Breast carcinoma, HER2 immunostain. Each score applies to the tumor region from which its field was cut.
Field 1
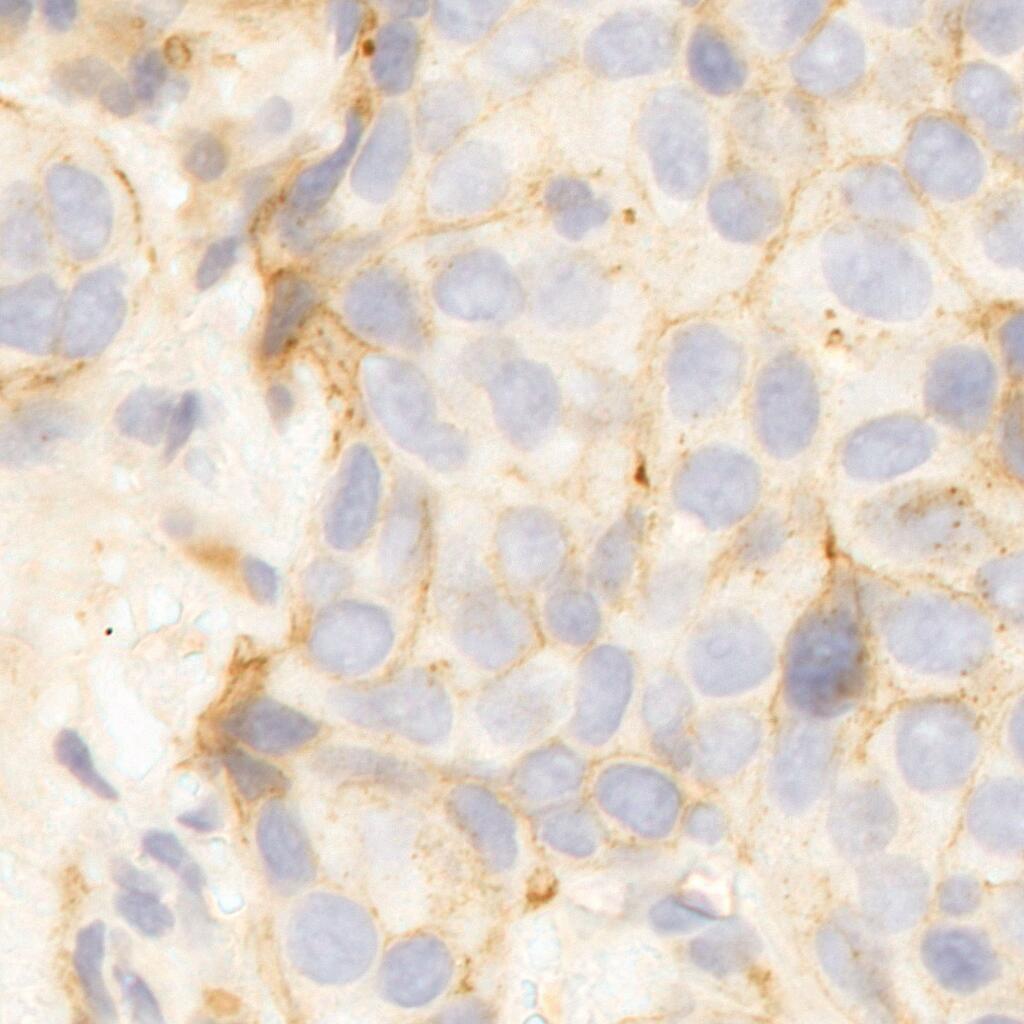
The region scores 1+, which is negative.
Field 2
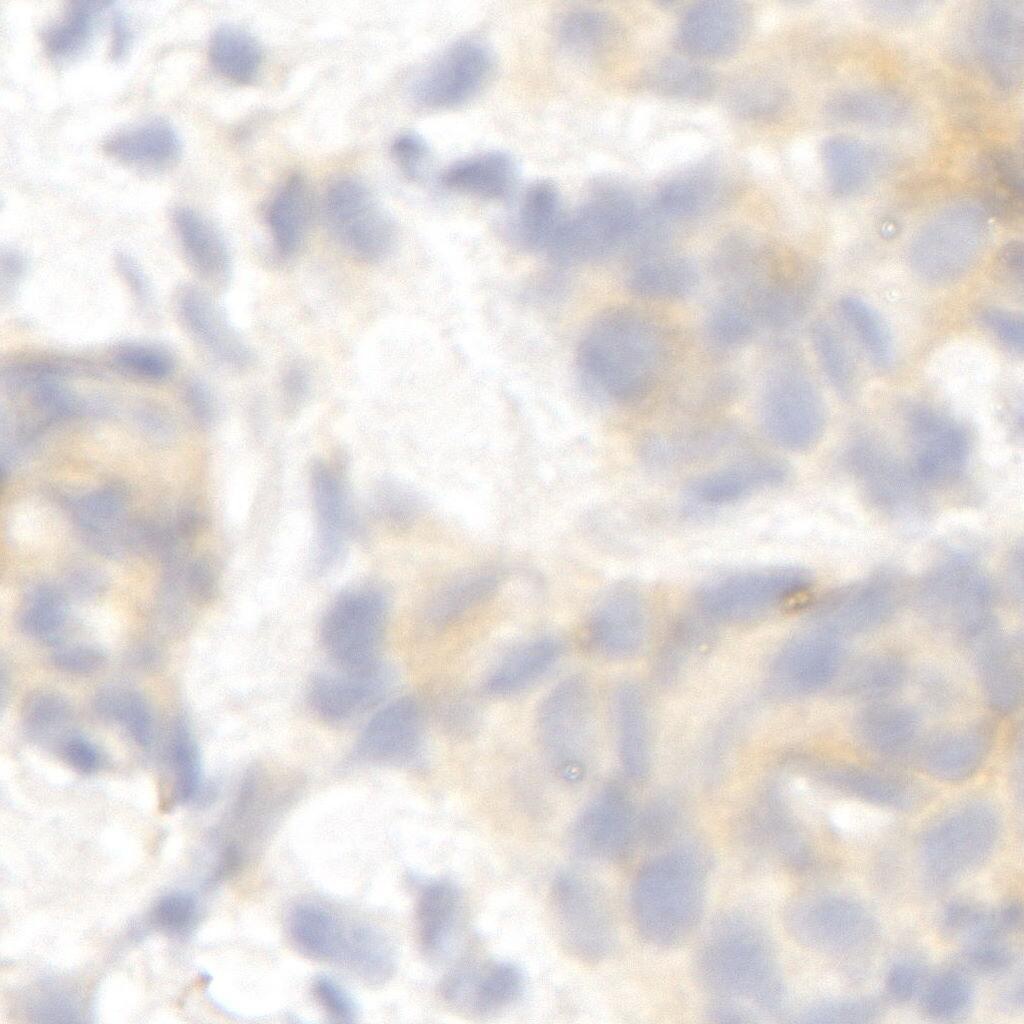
Region's HER2 IHC score: 0 (negative).
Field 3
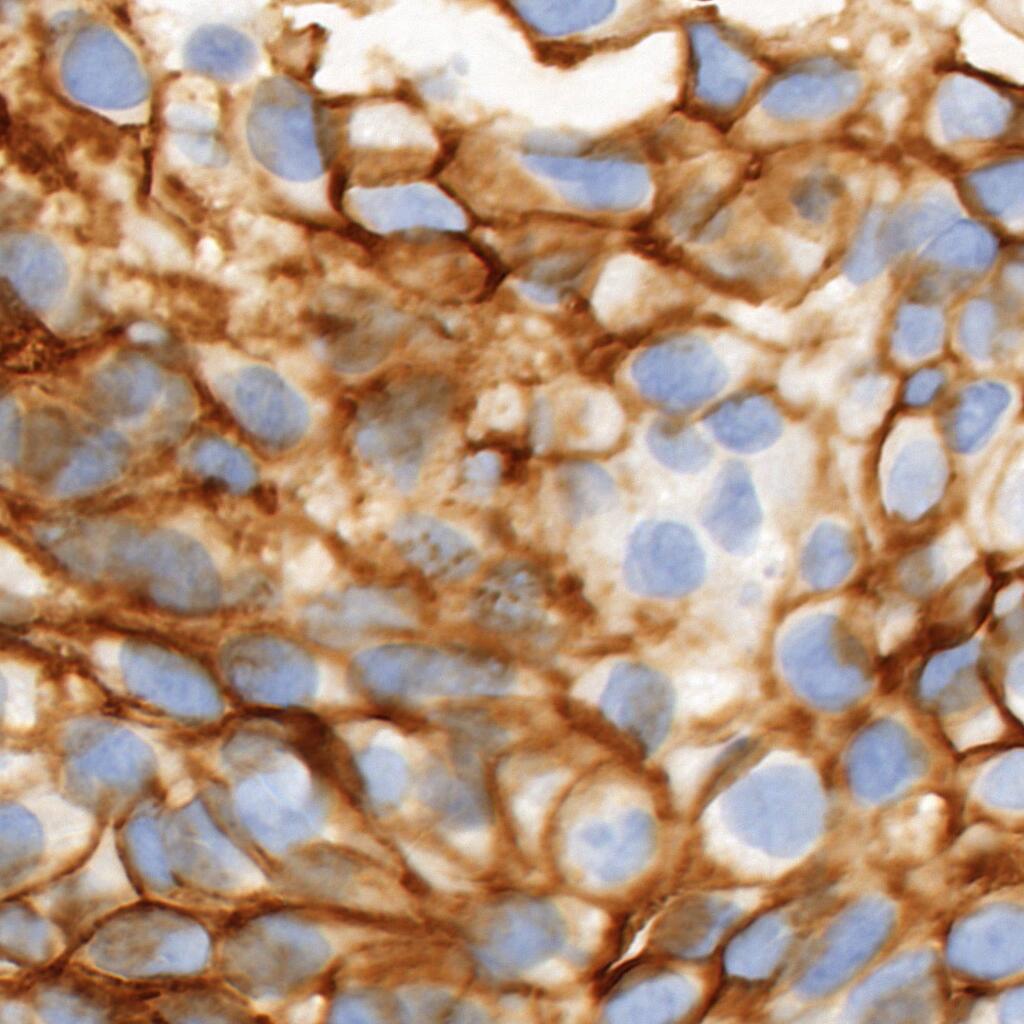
HER2 score of the region: 3+, positive. This score means strong, complete circumferential membrane staining in more than 10% of tumor cells.